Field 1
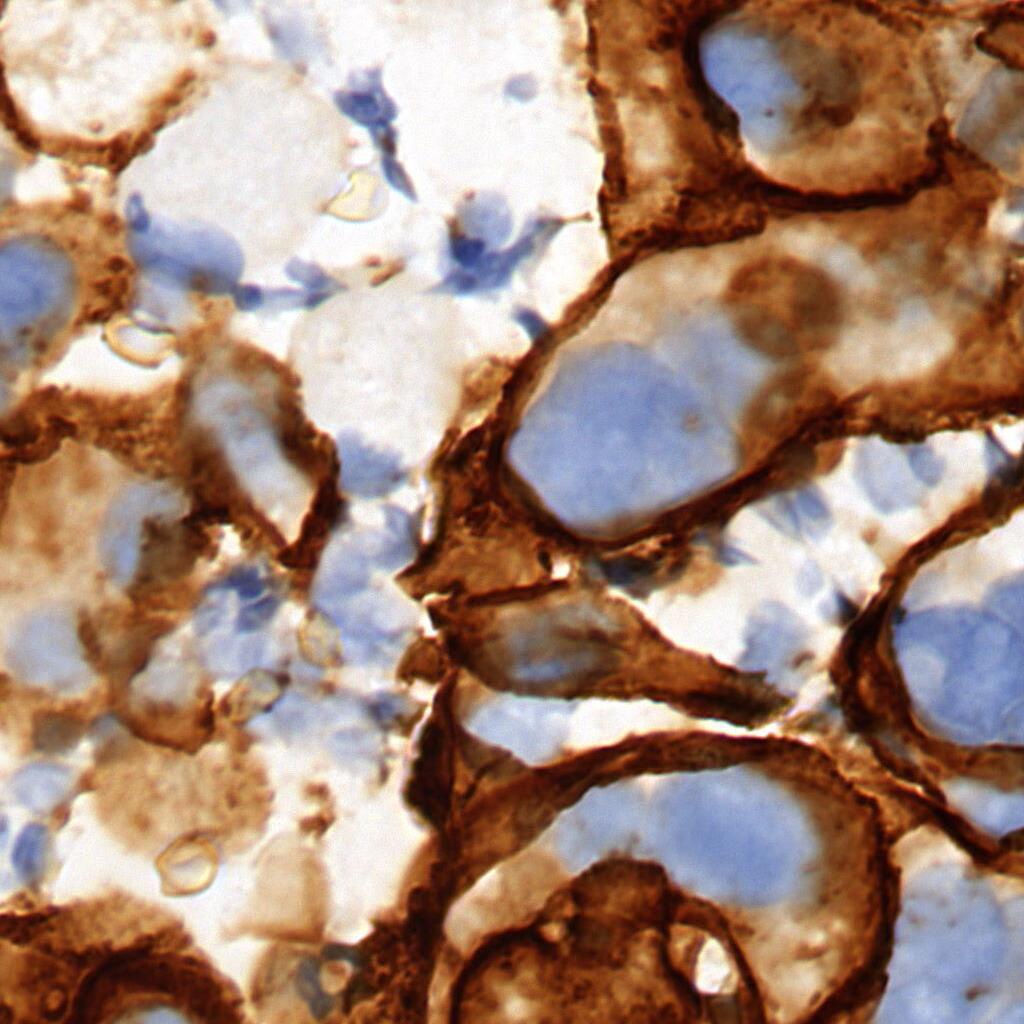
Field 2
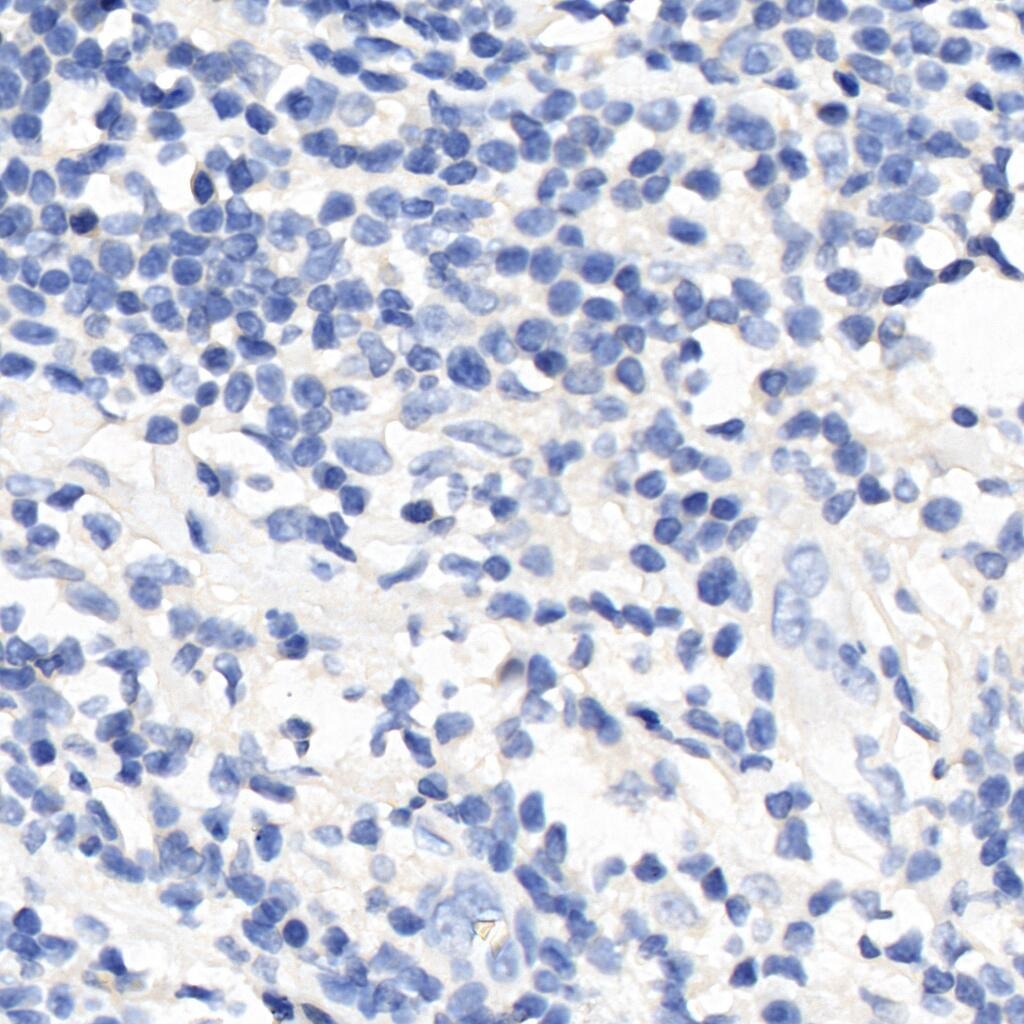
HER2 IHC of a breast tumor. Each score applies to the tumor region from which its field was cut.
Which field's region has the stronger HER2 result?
The region of Field 1 (3+) scores higher than the region of Field 2 (0).
Field 1: positive.
Field 2: negative.